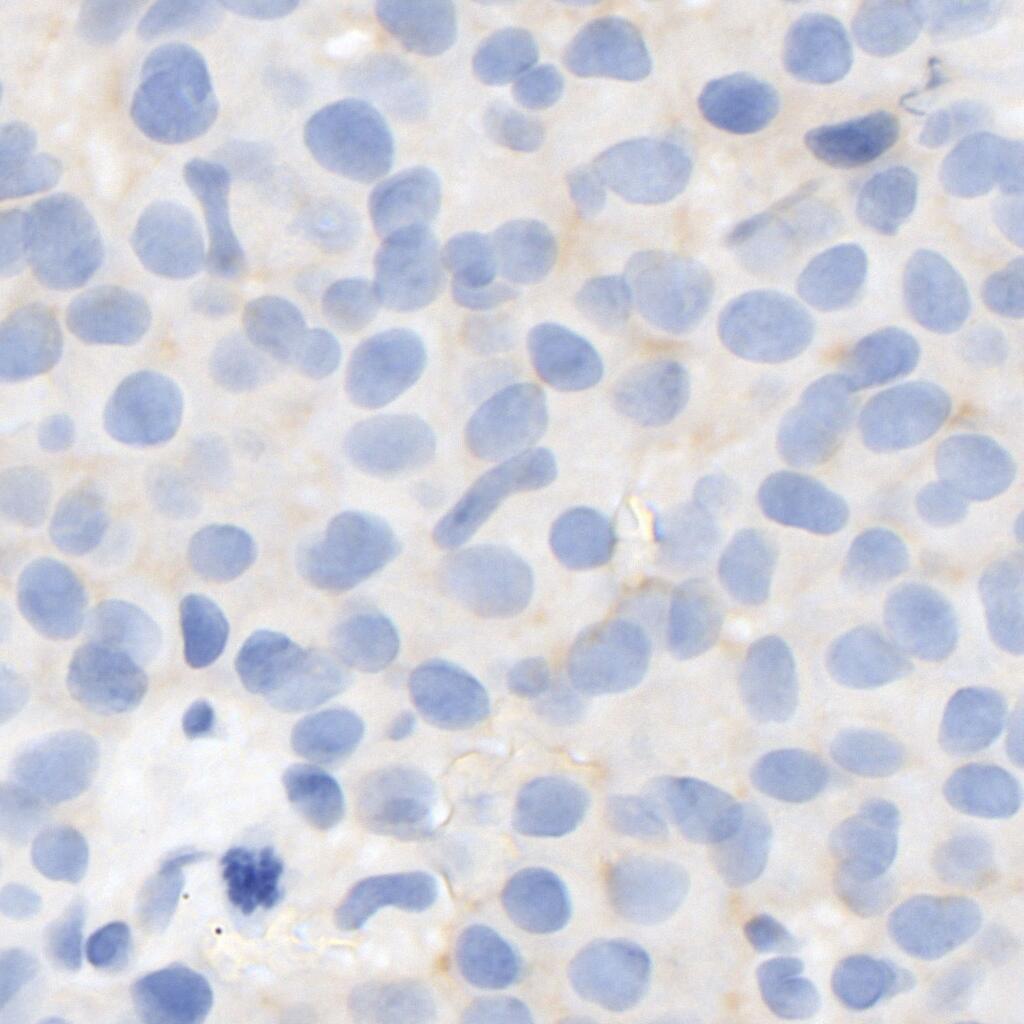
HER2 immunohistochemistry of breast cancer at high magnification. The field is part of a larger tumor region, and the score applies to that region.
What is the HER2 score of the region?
The region is negative for HER2 by immunohistochemistry (score 0).